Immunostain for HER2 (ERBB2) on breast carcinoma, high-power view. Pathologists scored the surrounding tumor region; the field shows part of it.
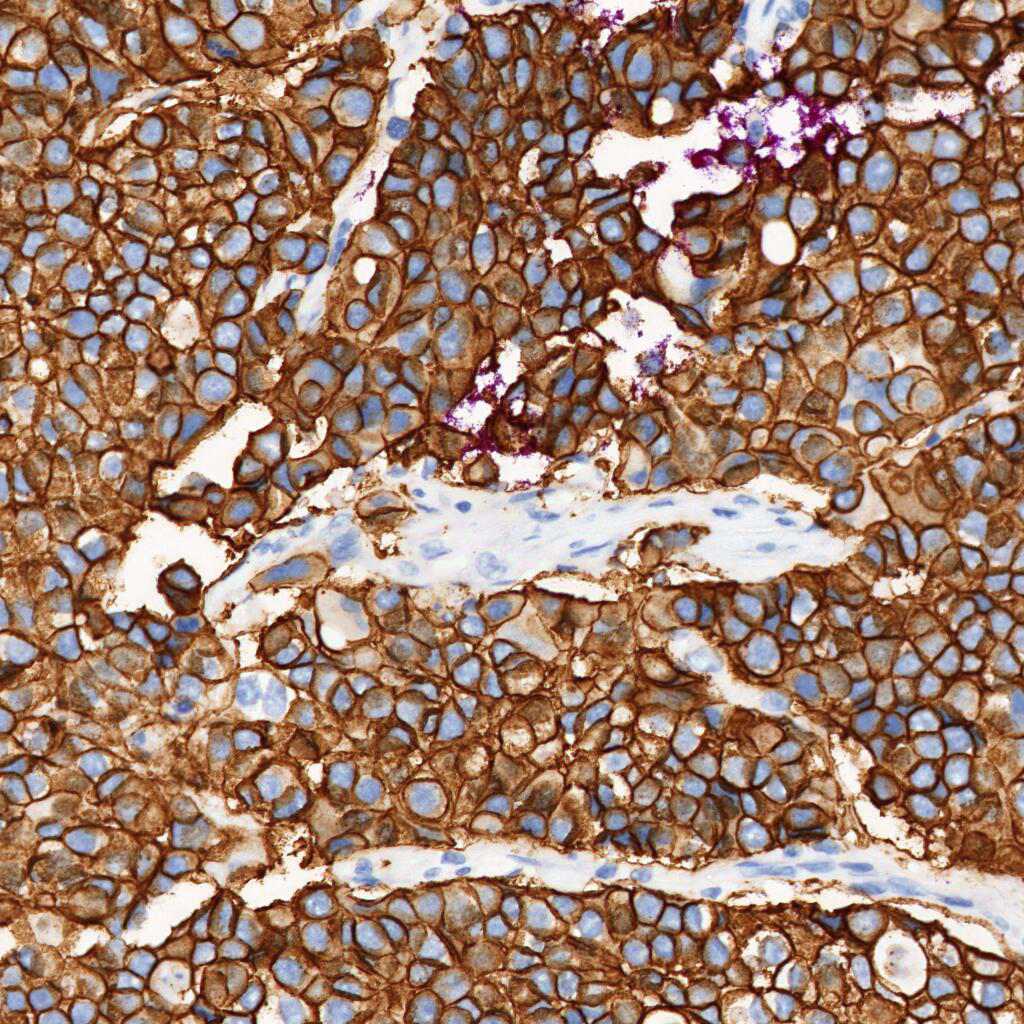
{"region_her2_ihc_score": "3+", "interpretation": "positive"}